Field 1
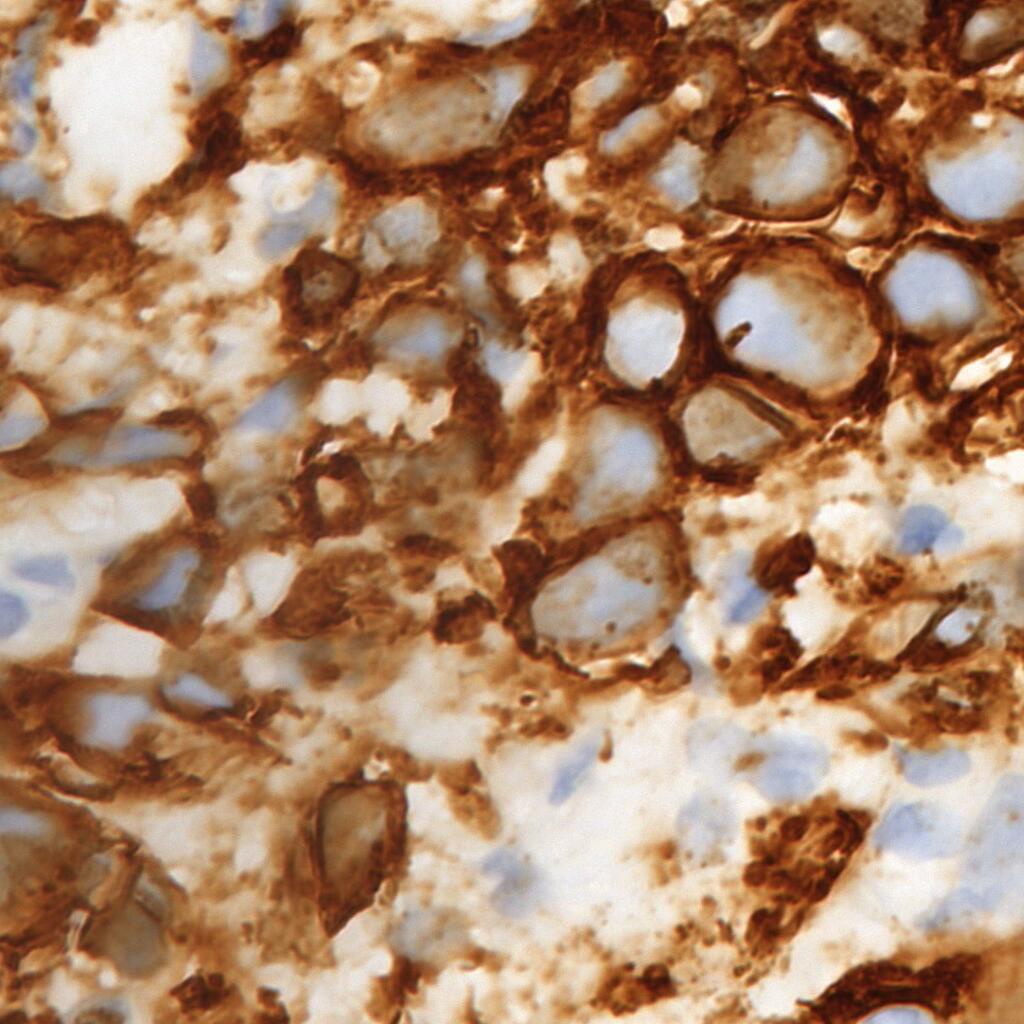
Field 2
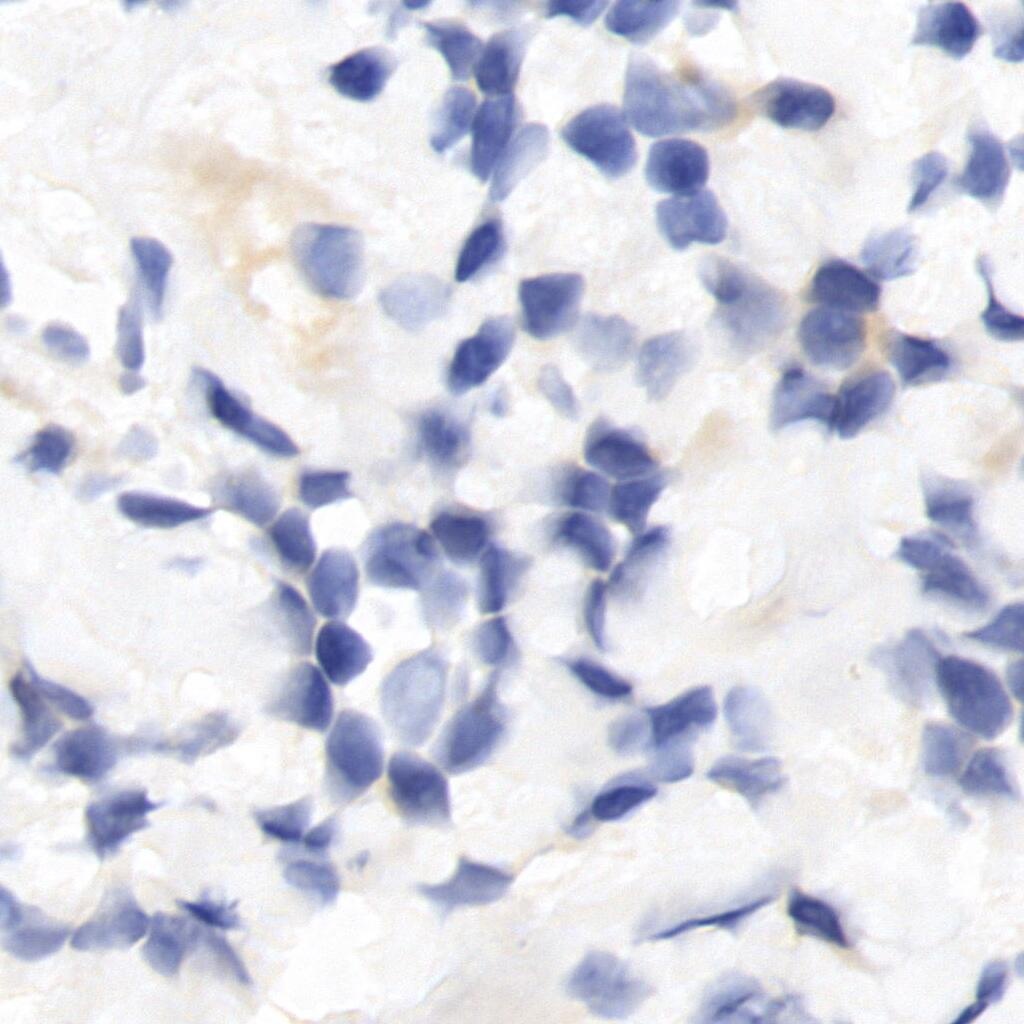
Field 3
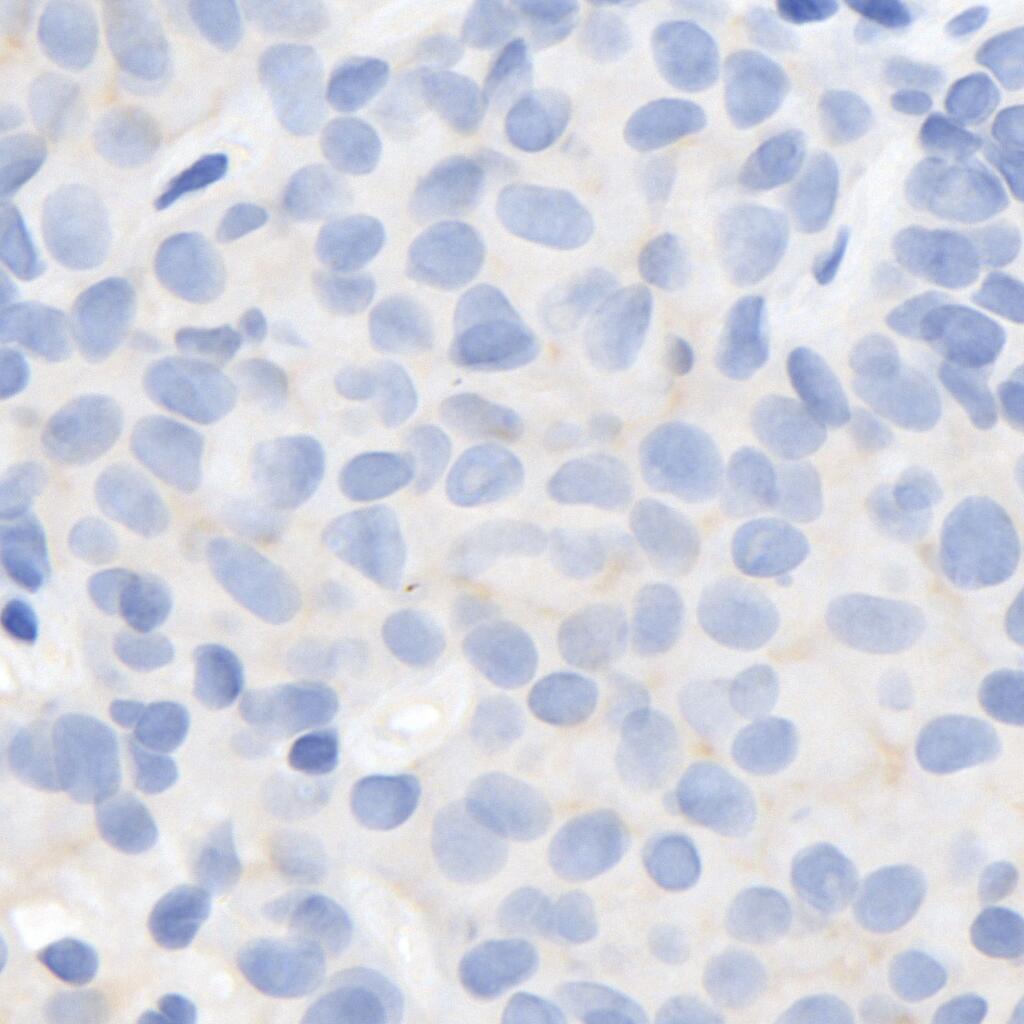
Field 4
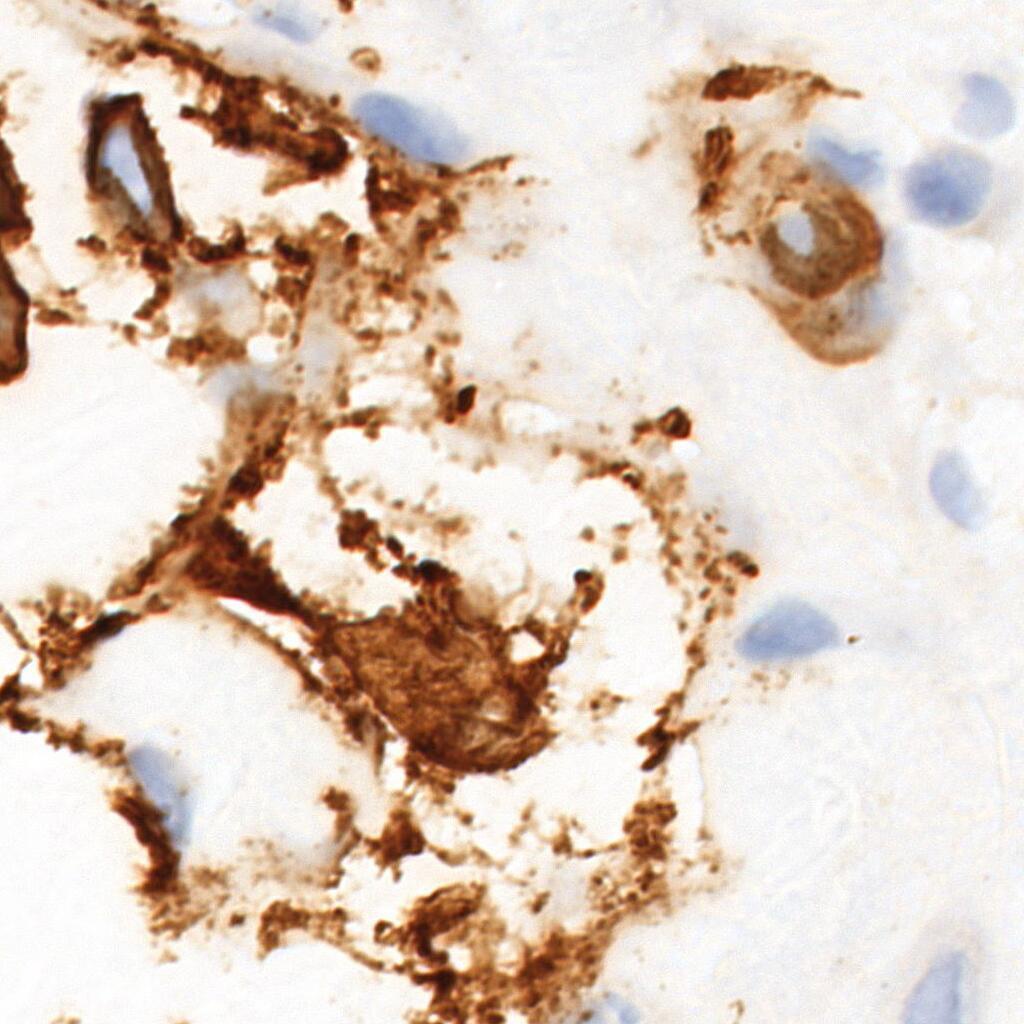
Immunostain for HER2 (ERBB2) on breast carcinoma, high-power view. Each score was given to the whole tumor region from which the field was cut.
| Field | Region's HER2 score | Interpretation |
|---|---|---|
| 1 | 3+ | positive |
| 2 | 0 | negative |
| 3 | 0 | negative |
| 4 | 3+ | positive |